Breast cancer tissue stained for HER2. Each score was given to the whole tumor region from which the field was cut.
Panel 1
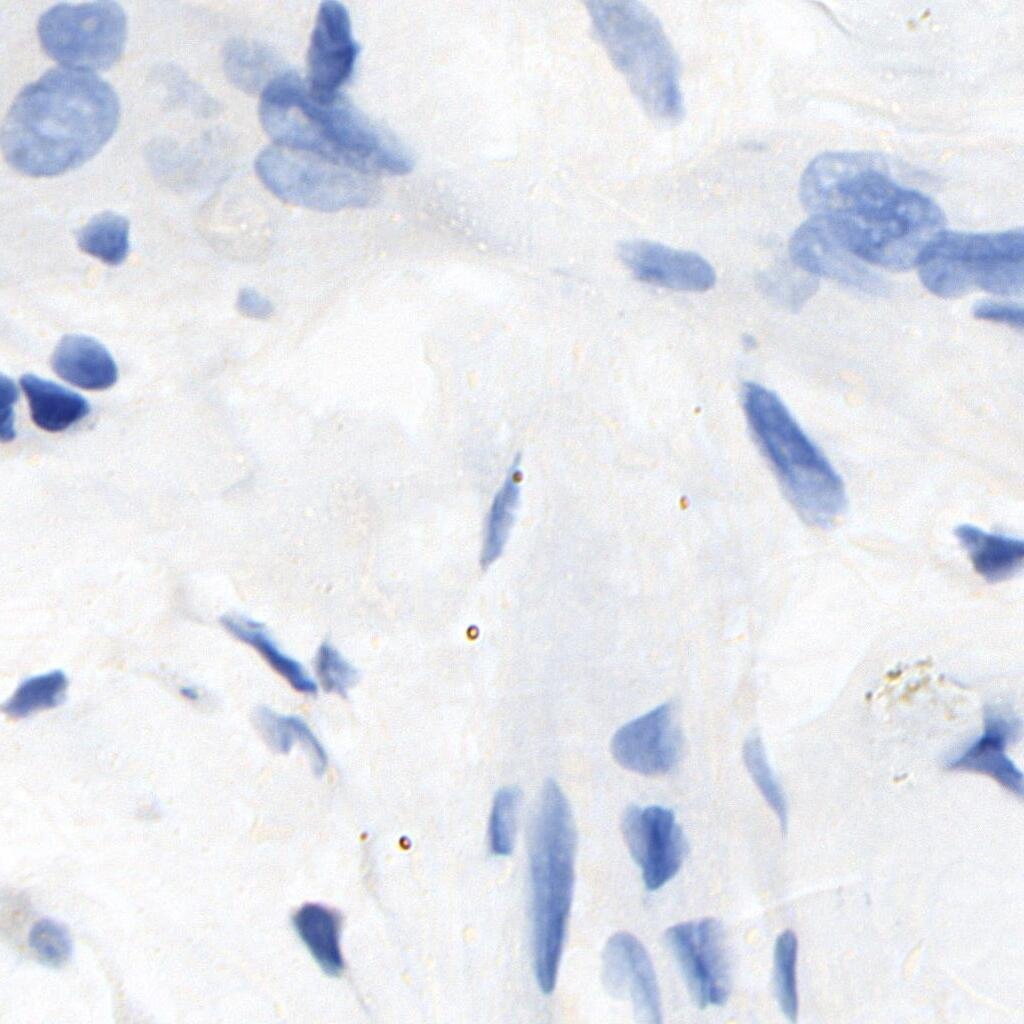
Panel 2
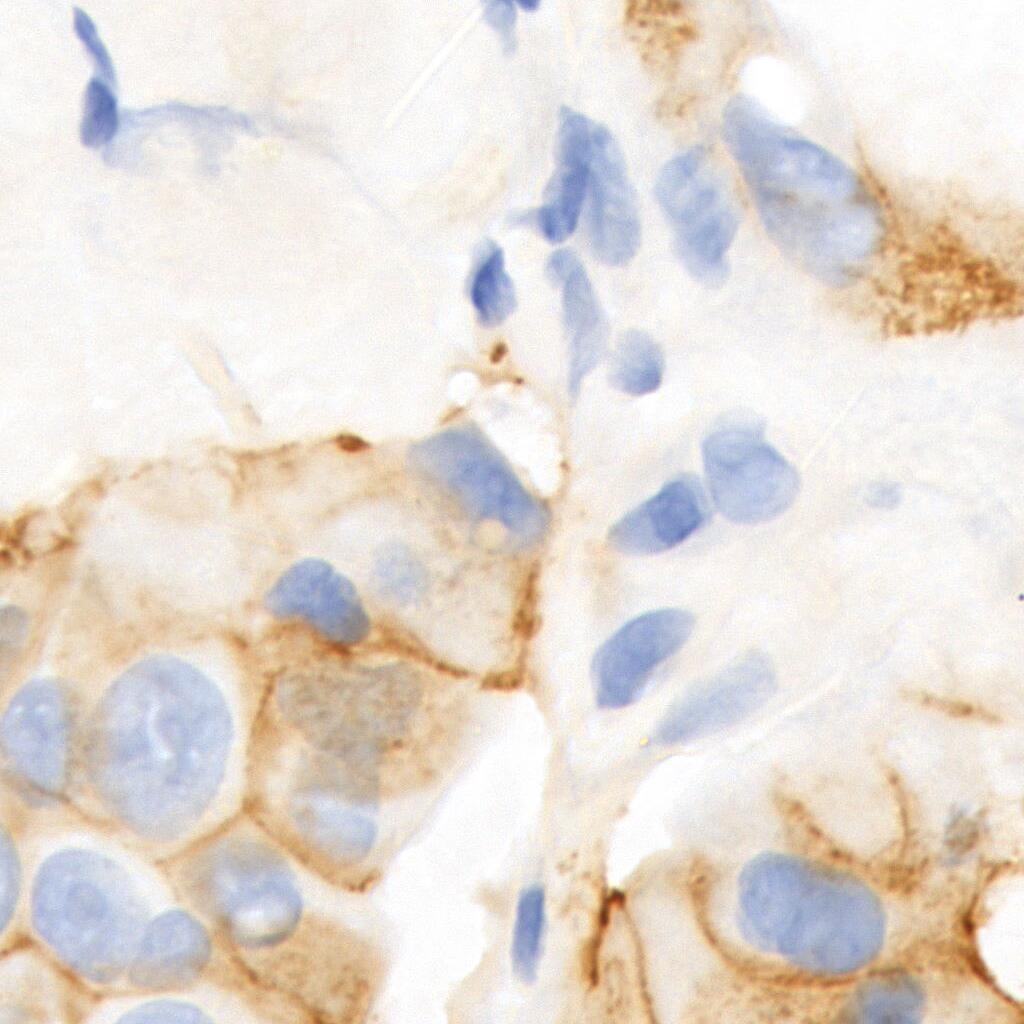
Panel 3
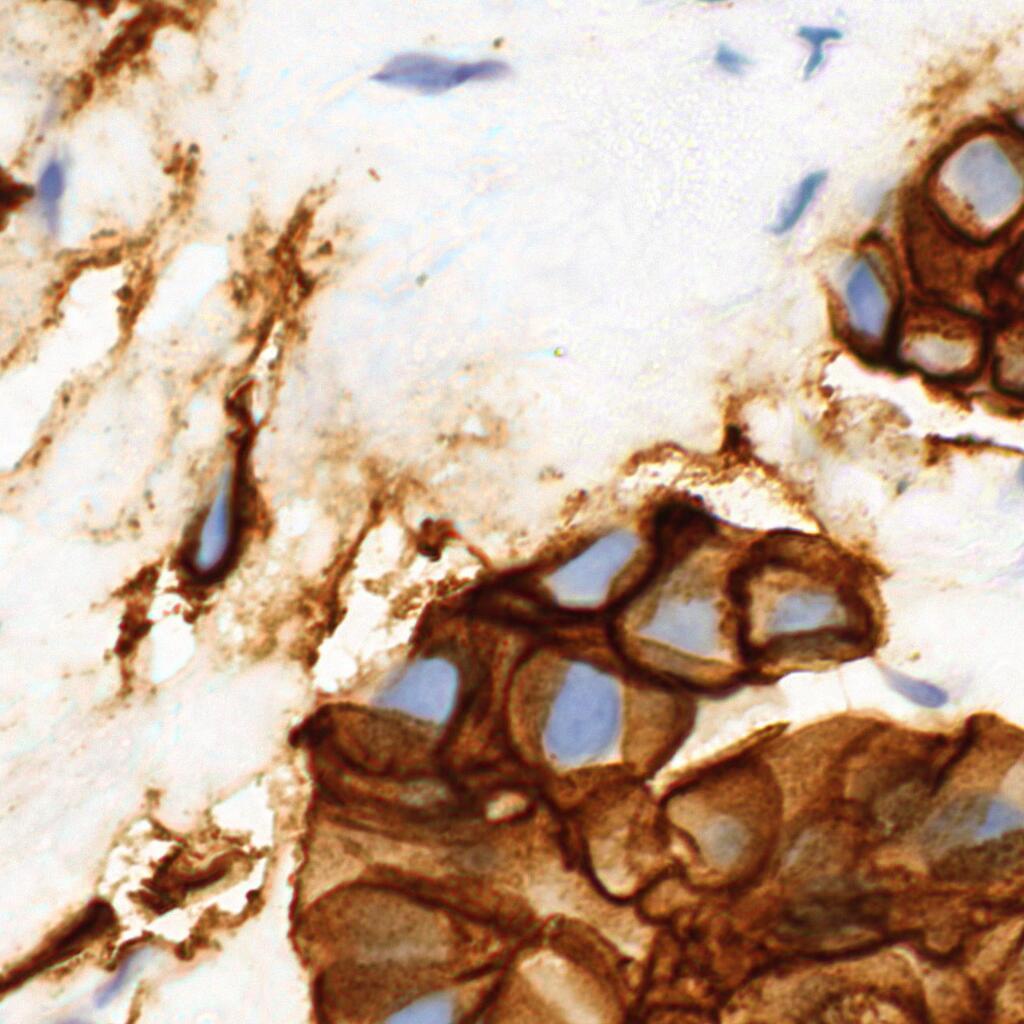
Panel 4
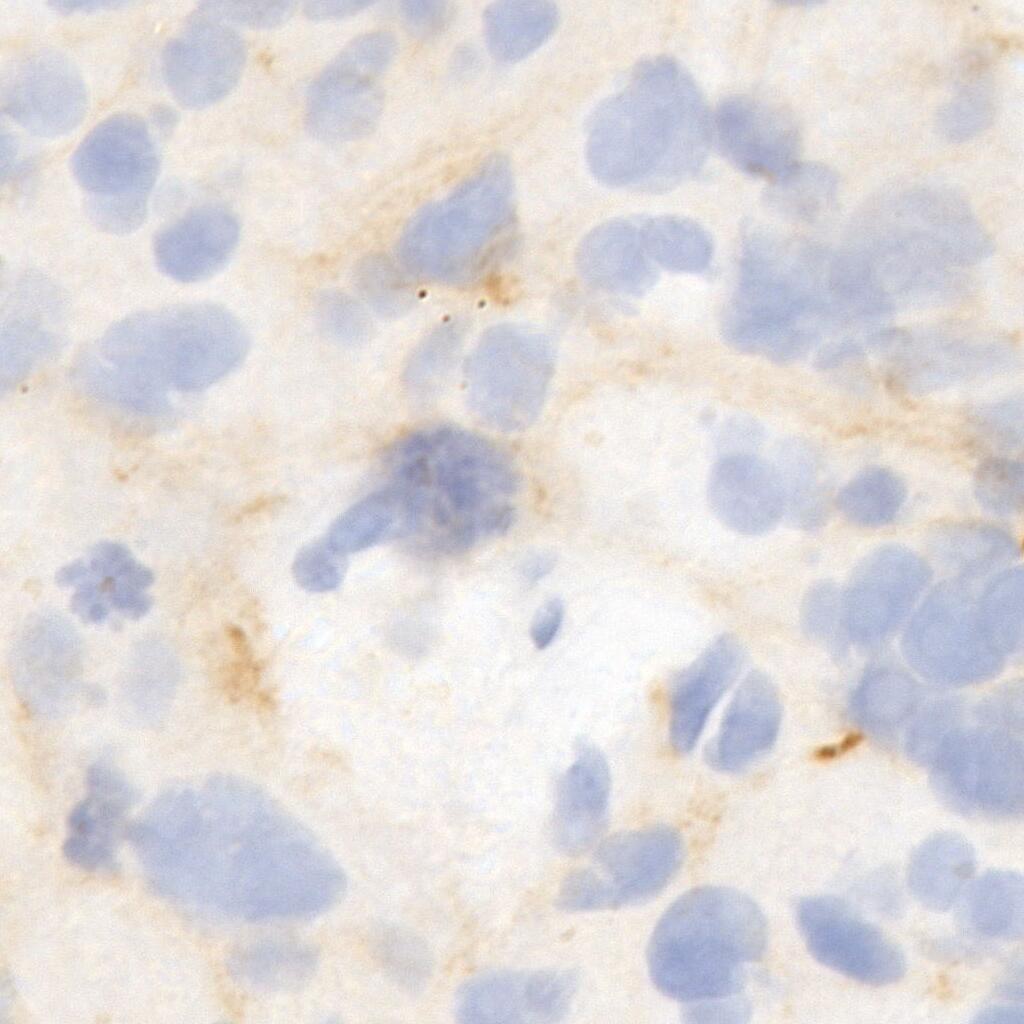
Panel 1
The region scores 0, which is negative.
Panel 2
HER2 score of the region: 2+ (equivocal).
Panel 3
Region's HER2 IHC score: 3+, positive.
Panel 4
The region is negative for HER2 by immunohistochemistry (score 1+).